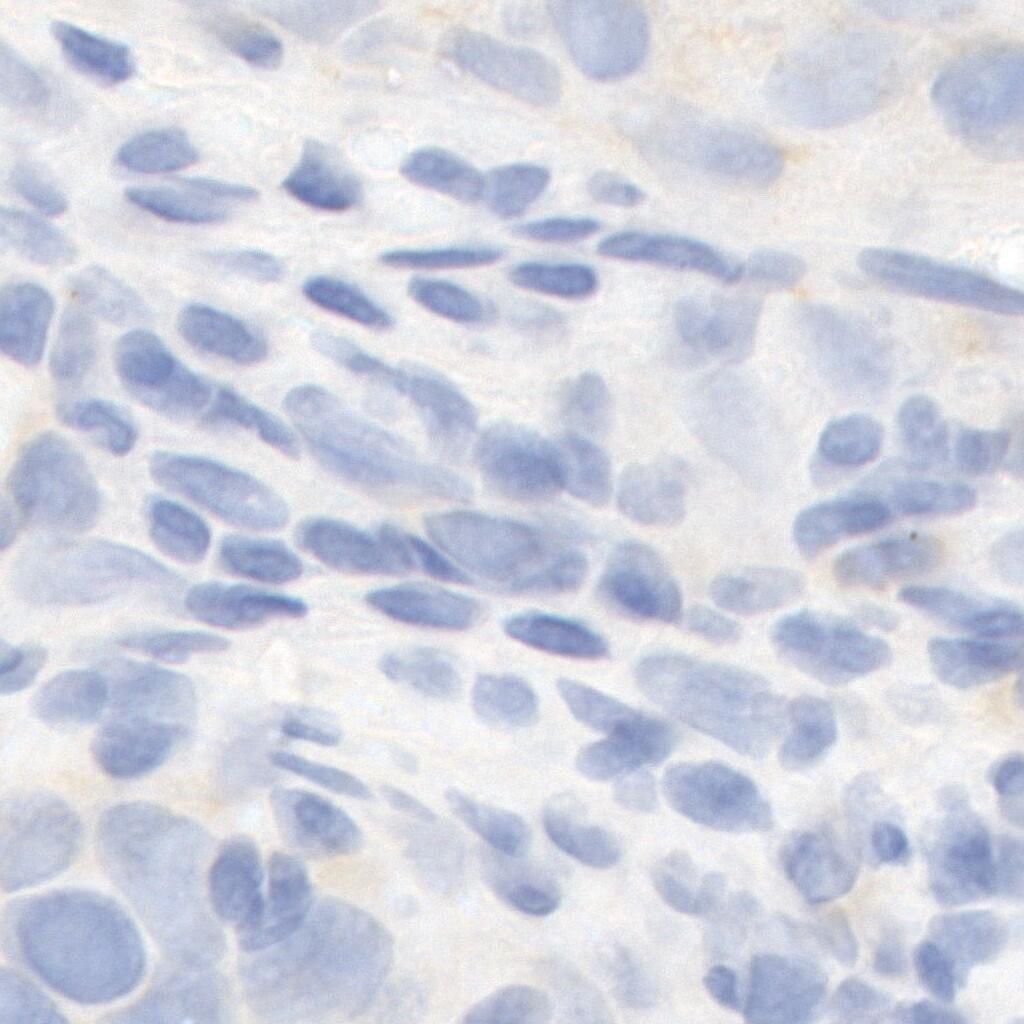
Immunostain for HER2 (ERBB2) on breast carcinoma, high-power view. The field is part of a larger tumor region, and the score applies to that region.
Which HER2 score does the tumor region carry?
The region scores 0, which is negative.